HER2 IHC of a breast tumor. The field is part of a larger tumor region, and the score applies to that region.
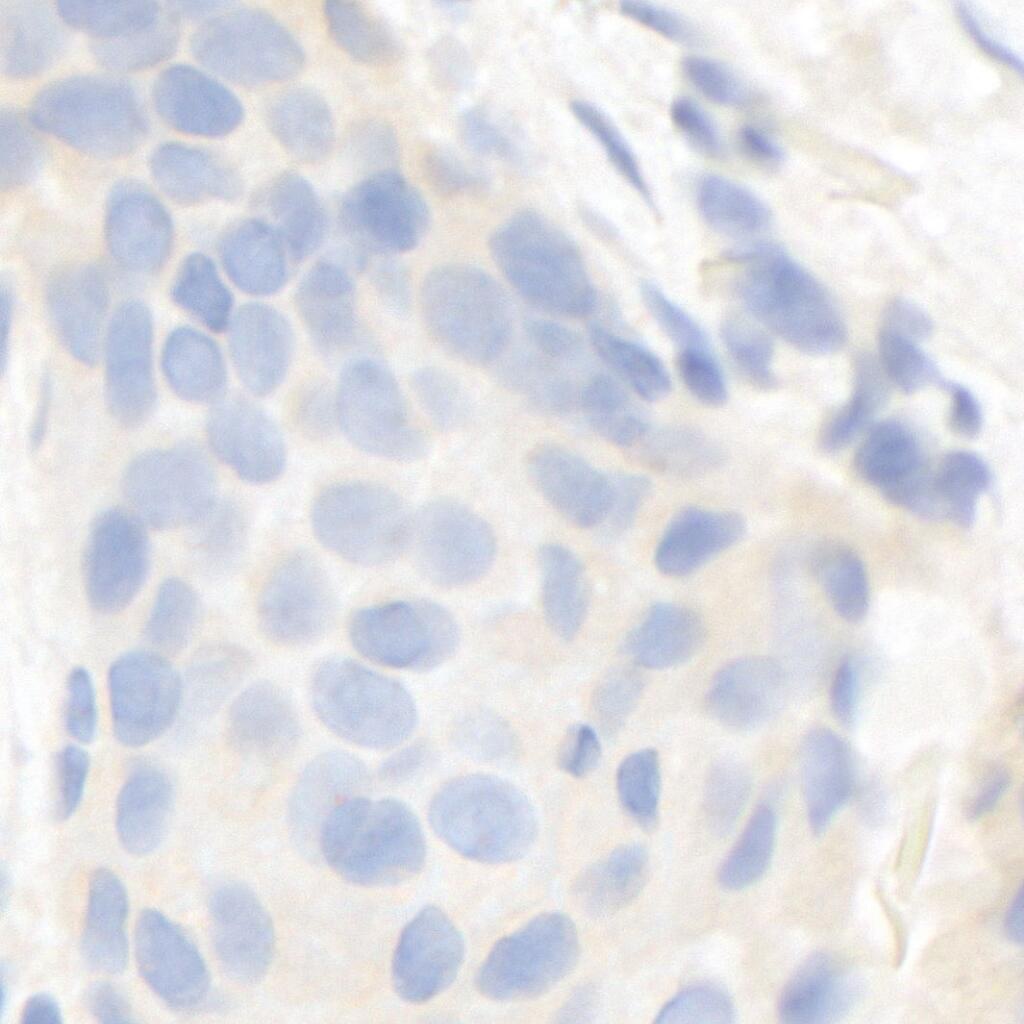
HER2 score of the region: 0
Interpretation: negative